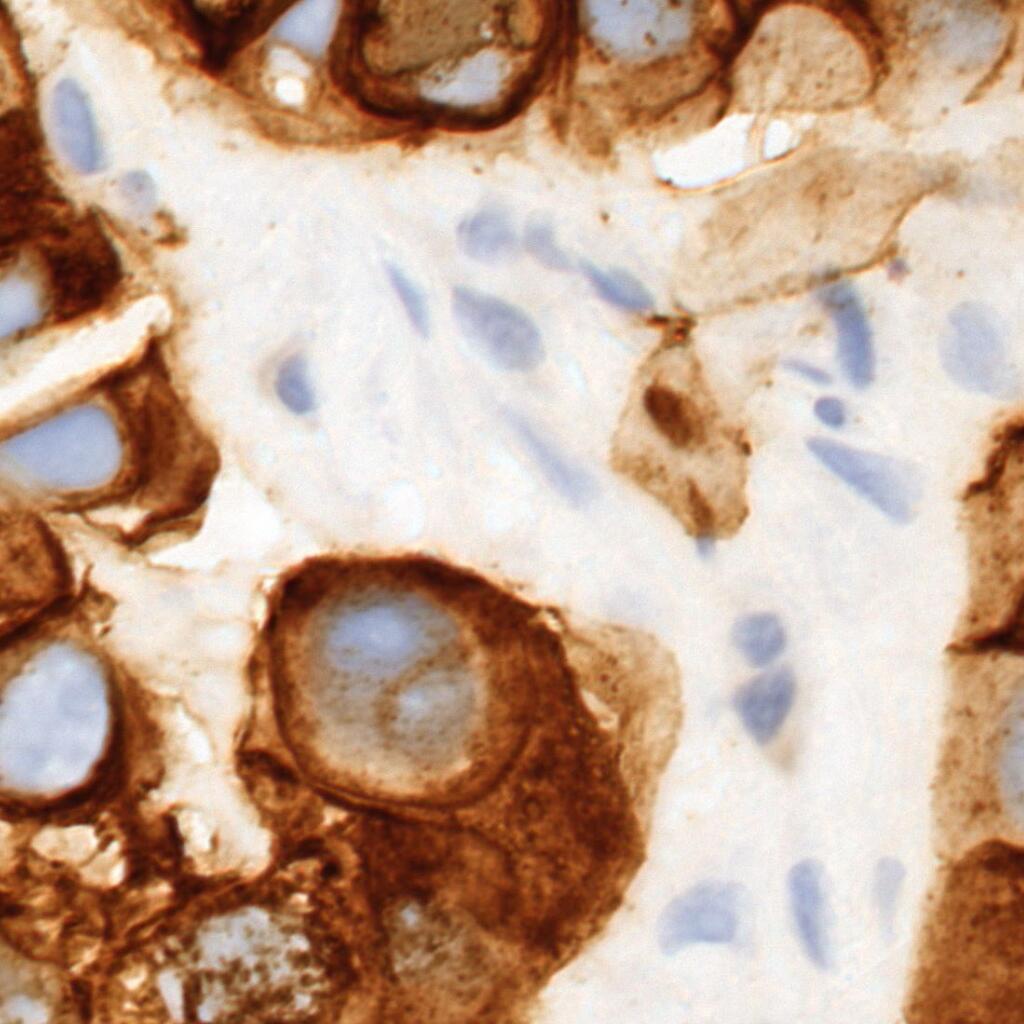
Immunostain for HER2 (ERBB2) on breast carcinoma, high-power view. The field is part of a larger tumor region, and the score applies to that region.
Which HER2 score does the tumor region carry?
The region scores 3+, a score defined as intense, complete circumferential membrane staining in over 10% of tumor cells. The result is positive.